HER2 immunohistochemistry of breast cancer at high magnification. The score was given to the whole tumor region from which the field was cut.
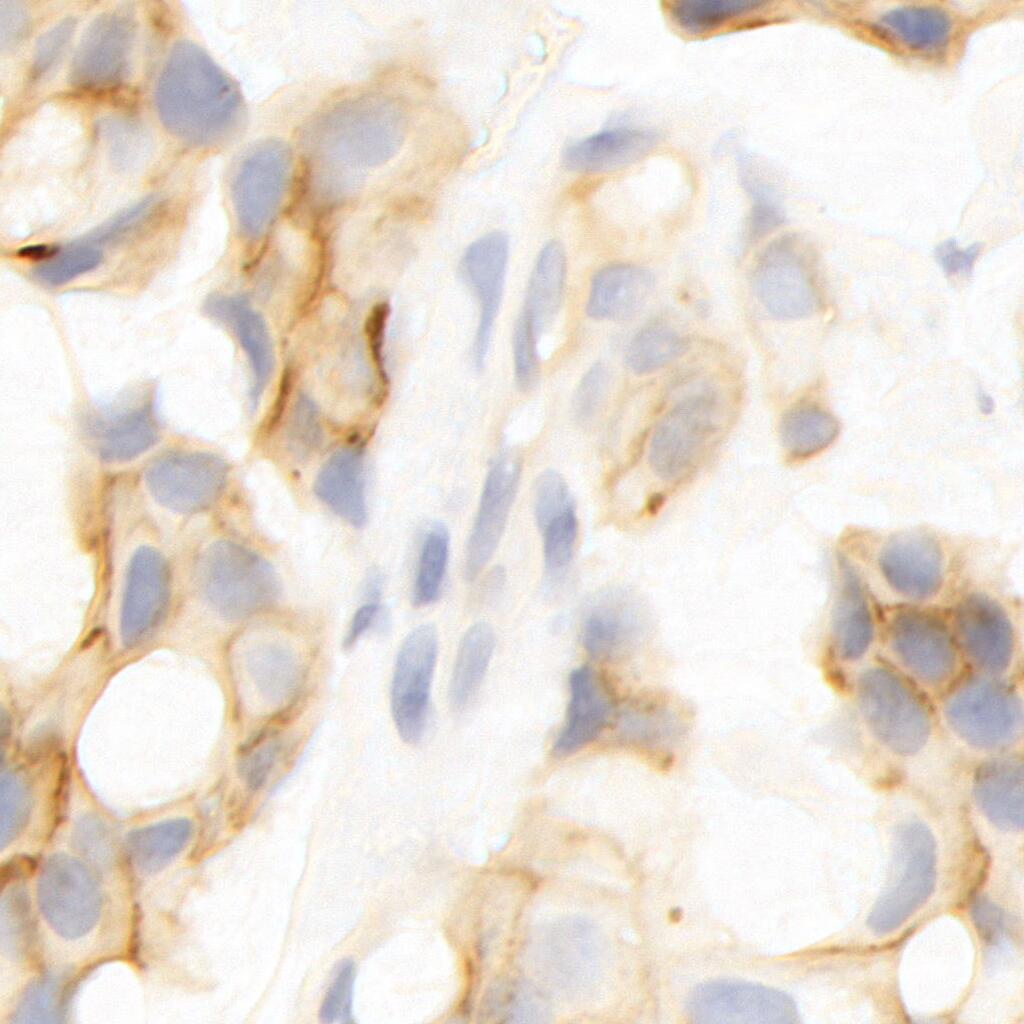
Region's HER2 IHC score: 1+ (negative).